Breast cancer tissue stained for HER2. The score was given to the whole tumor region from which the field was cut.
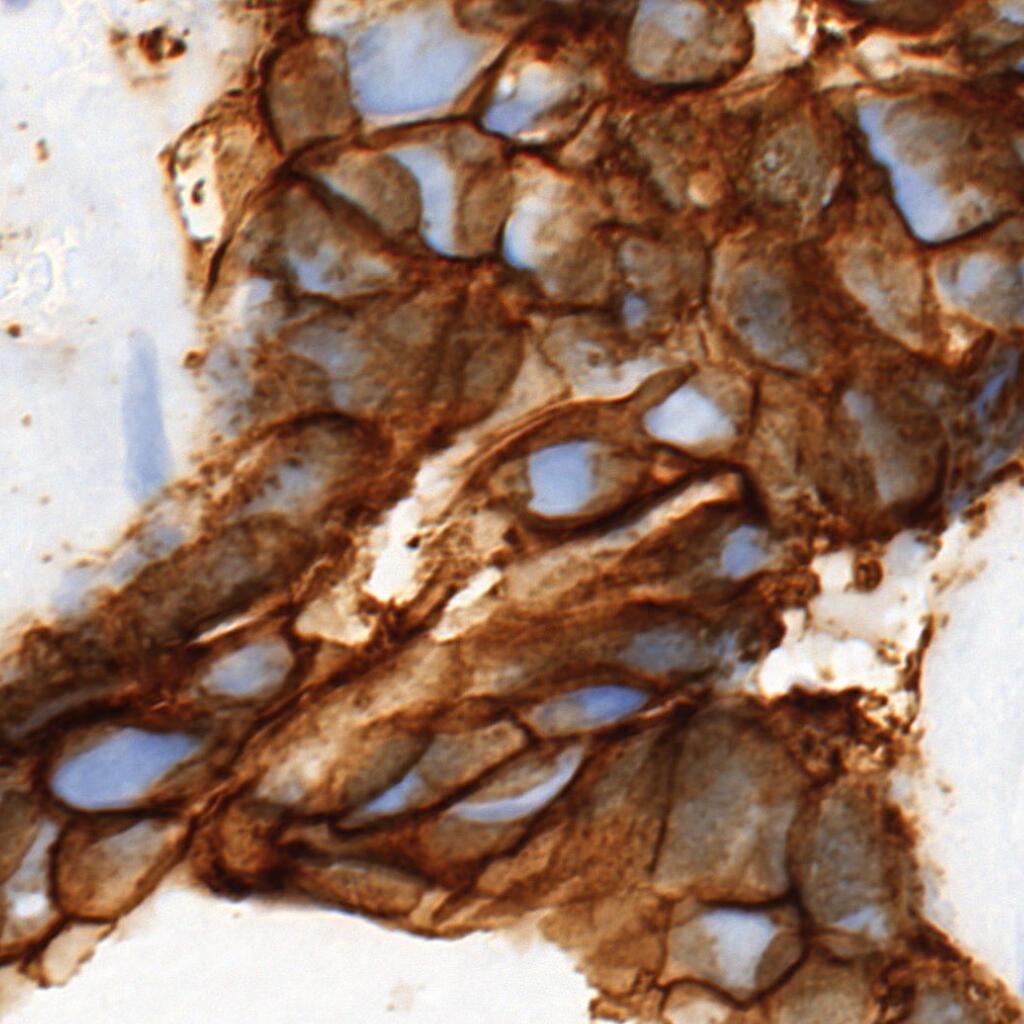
HER2 score of the region: 3+
Interpretation: positive